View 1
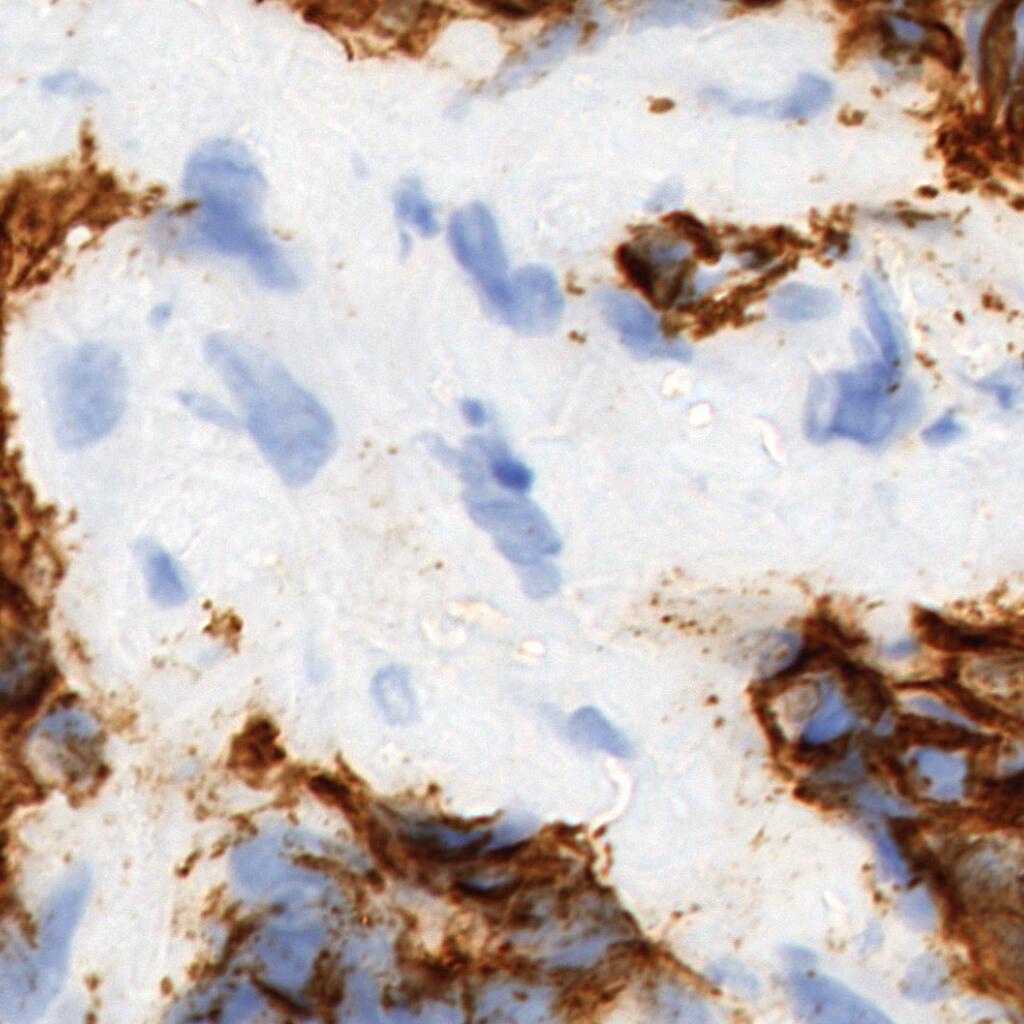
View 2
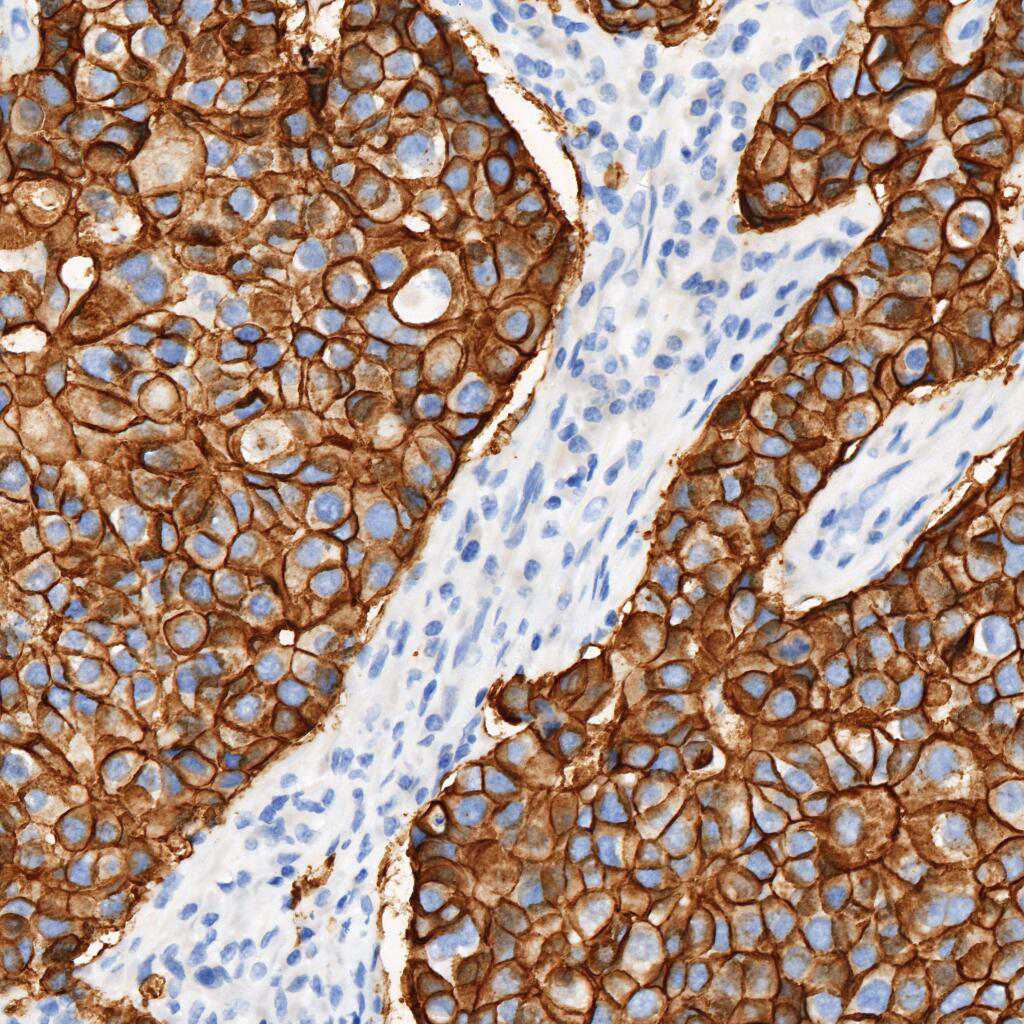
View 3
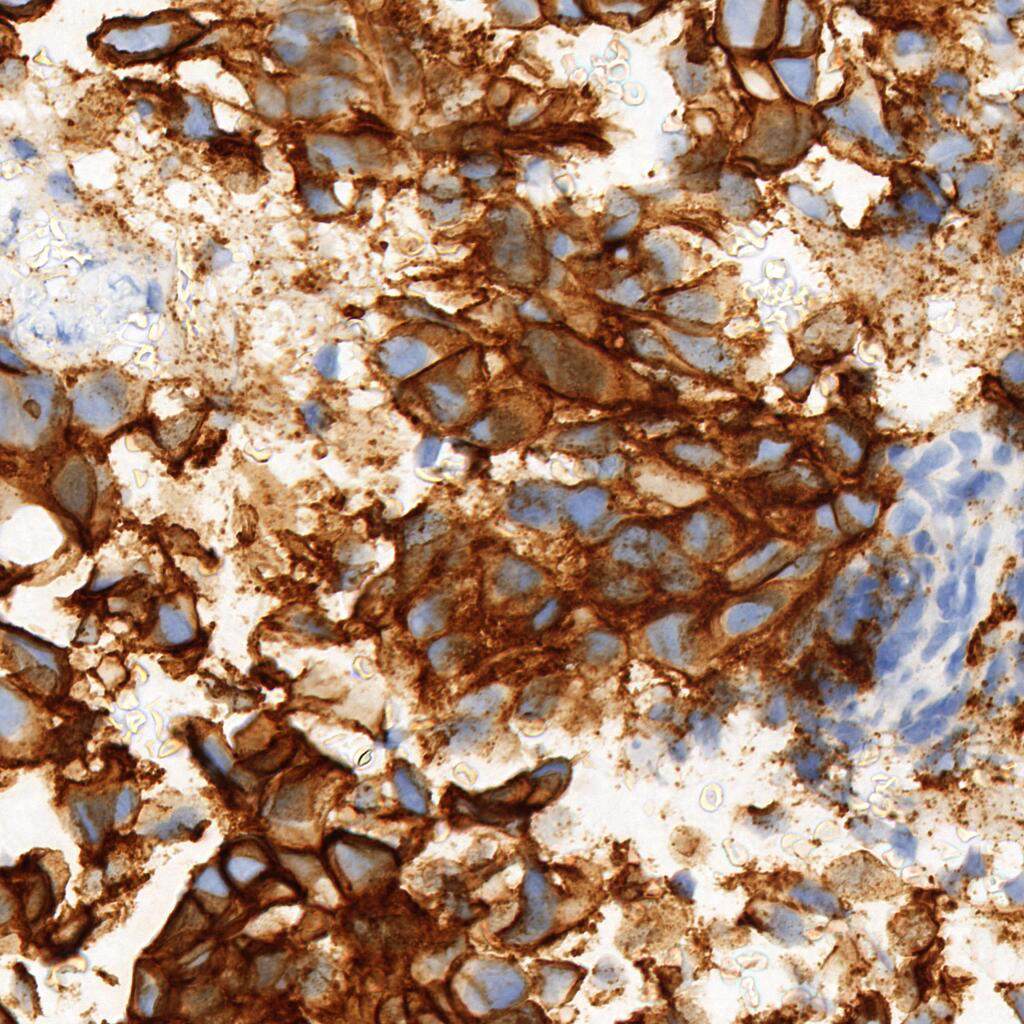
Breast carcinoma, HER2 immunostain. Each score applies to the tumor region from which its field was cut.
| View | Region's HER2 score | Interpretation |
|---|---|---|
| 1 | 3+ | positive |
| 2 | 3+ | positive |
| 3 | 3+ | positive |